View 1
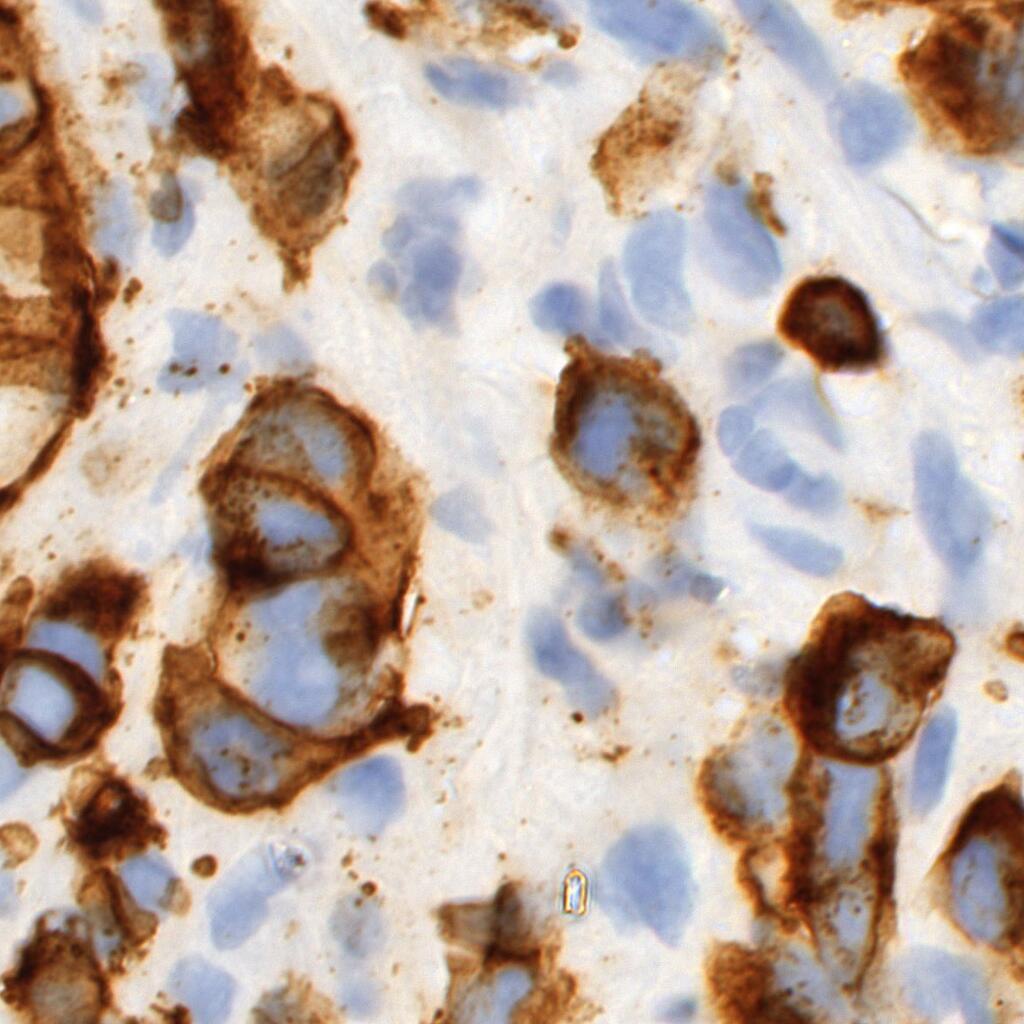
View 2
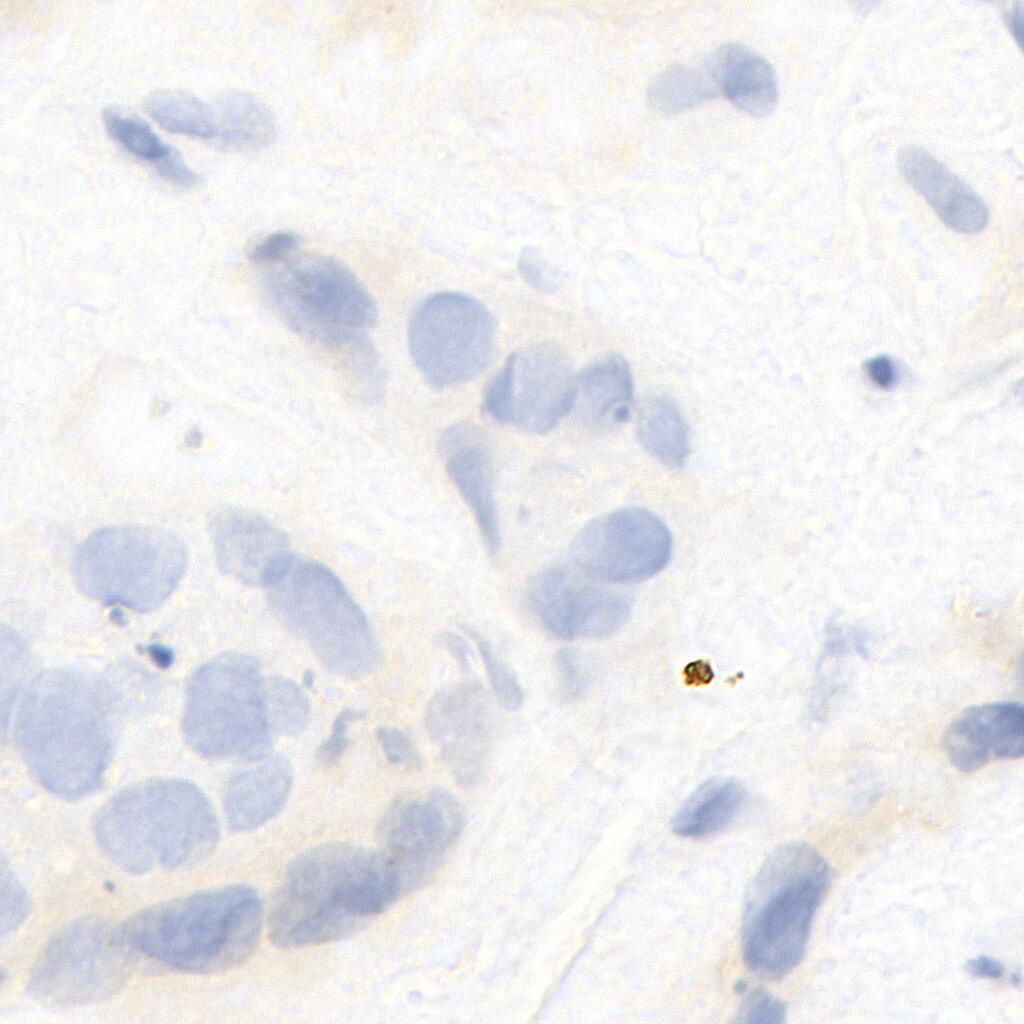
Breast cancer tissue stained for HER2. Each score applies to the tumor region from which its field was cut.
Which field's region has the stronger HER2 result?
The region of View 1 (3+) scores higher than the region of View 2 (0).
View 1: positive.
View 2: negative.